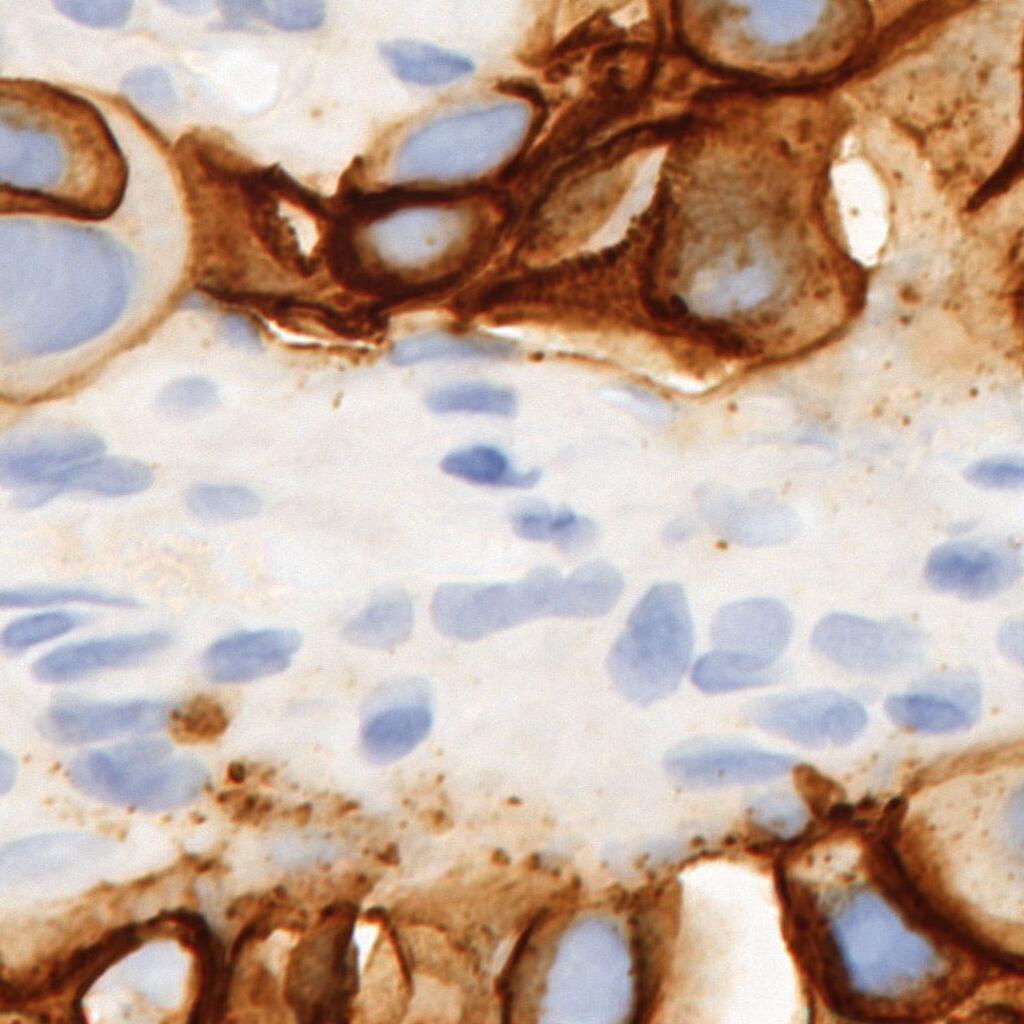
Breast carcinoma, HER2 immunostain.
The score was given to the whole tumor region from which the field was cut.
The region scores 3+, which is positive.